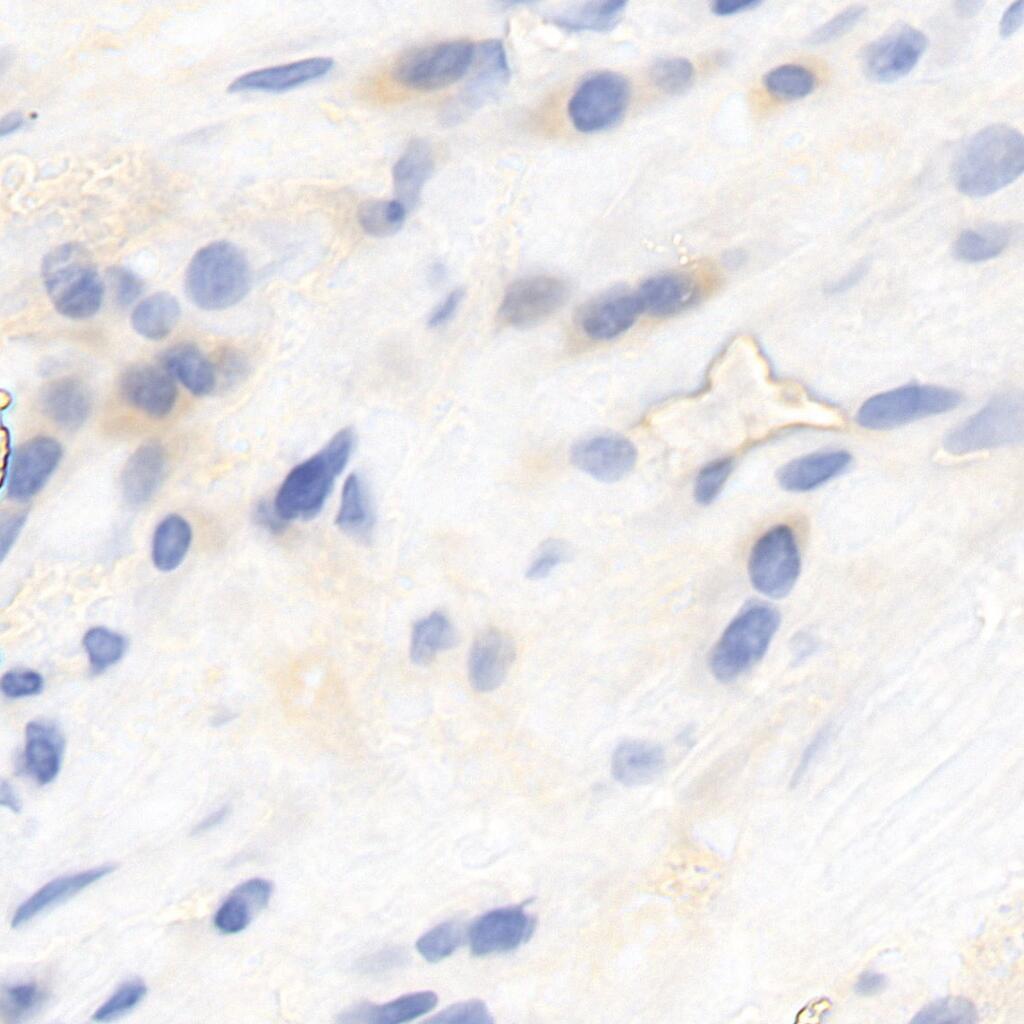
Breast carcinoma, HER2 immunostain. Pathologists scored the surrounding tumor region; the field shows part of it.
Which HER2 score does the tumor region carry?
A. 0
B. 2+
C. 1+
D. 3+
A. 0